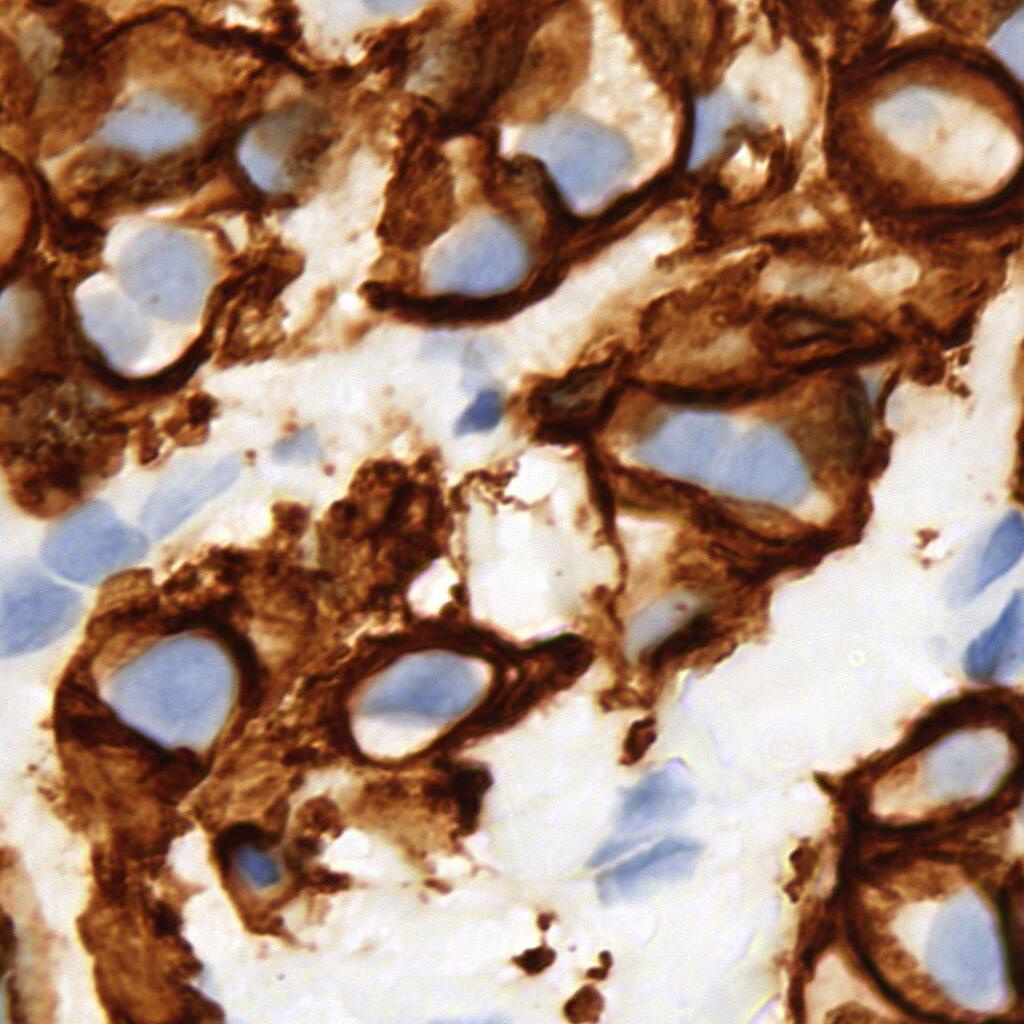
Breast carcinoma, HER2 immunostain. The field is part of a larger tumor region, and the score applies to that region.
IHC score of the tumor region: 3+
Interpretation: positive